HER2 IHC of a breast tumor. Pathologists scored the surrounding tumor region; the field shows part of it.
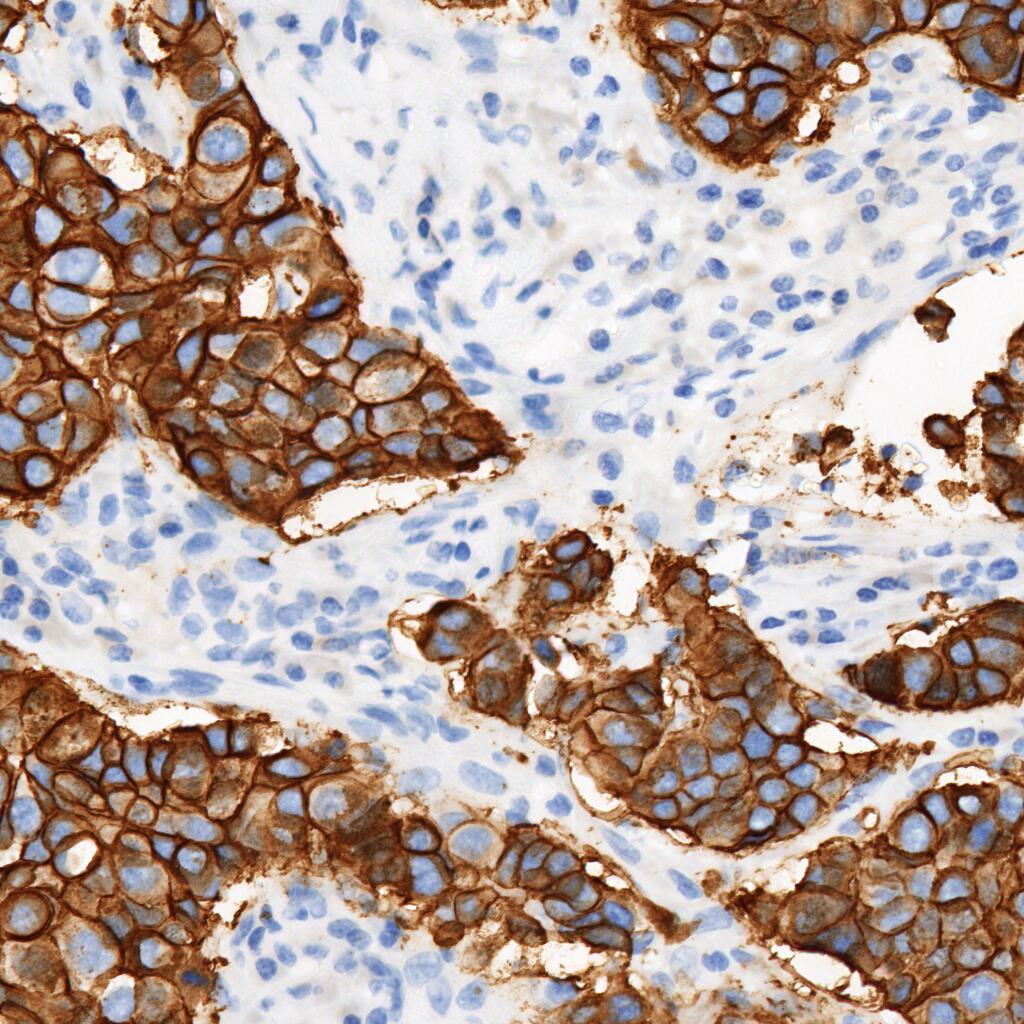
IHC score of the tumor region: 3+ (positive).